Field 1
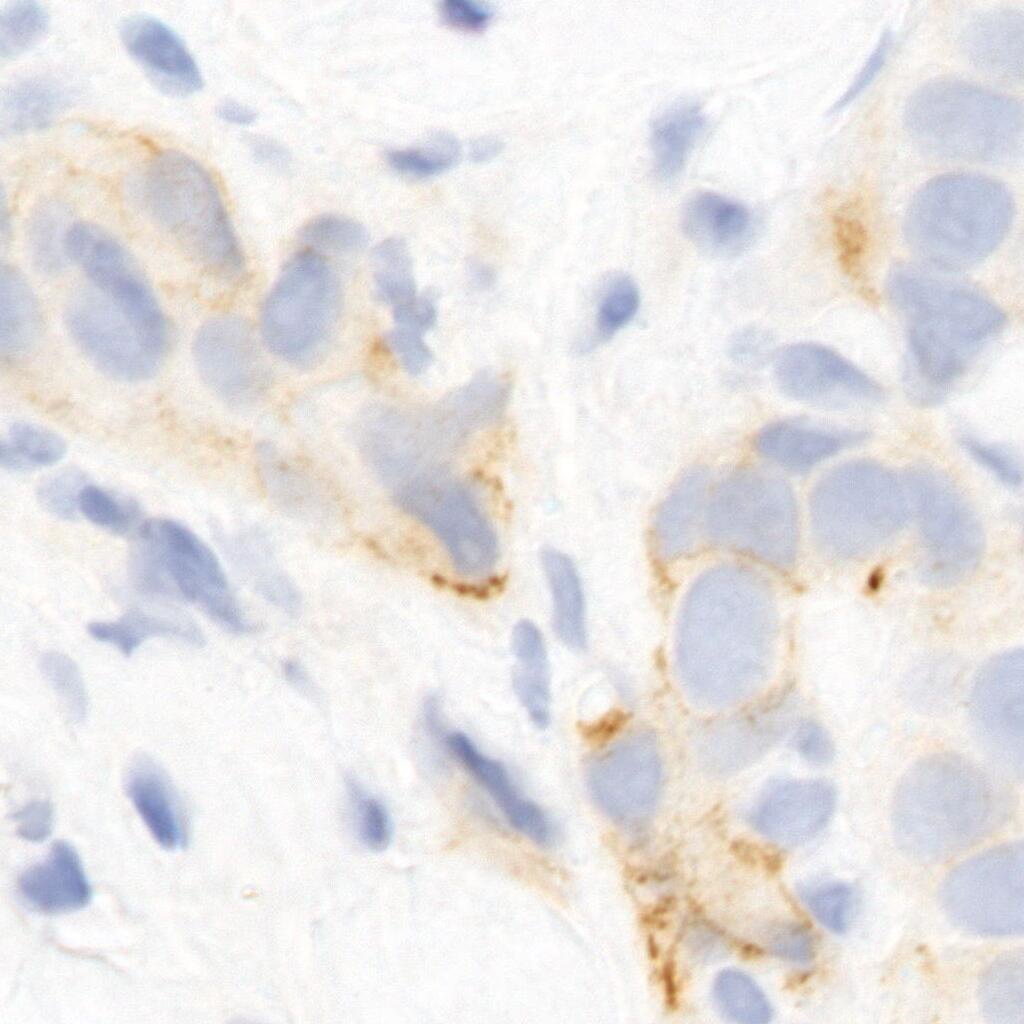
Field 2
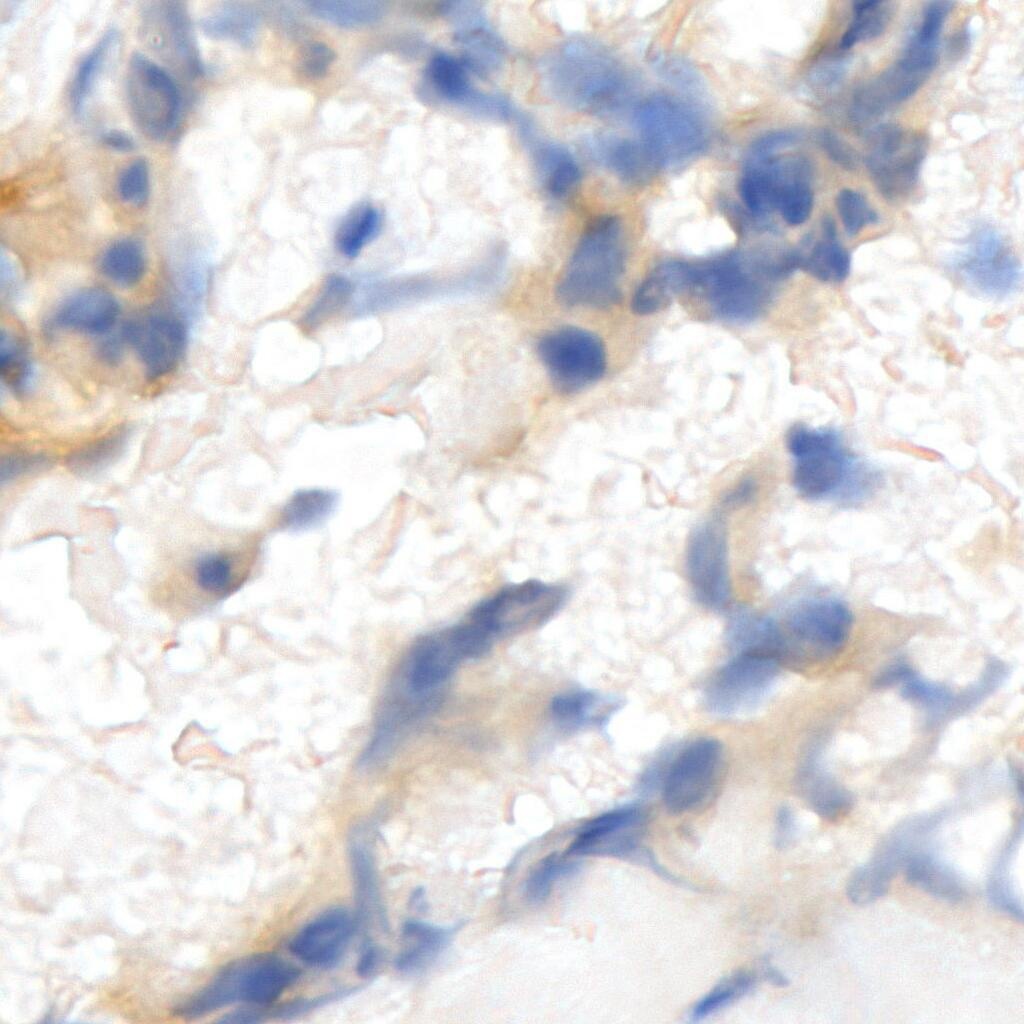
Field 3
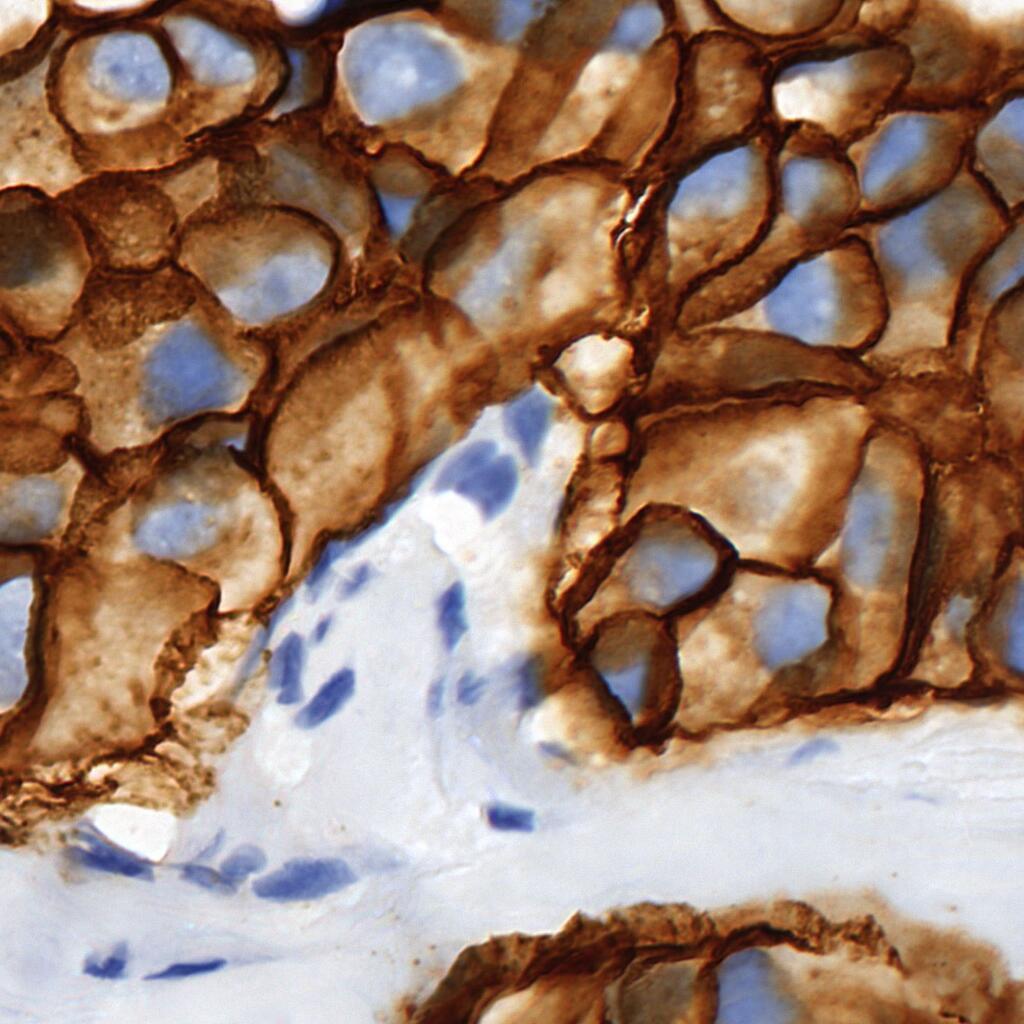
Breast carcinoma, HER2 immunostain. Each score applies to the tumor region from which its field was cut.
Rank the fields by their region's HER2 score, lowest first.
Field 2 (0), Field 1 (1+), Field 3 (3+).
Field 1: negative.
Field 2: negative.
Field 3: positive.